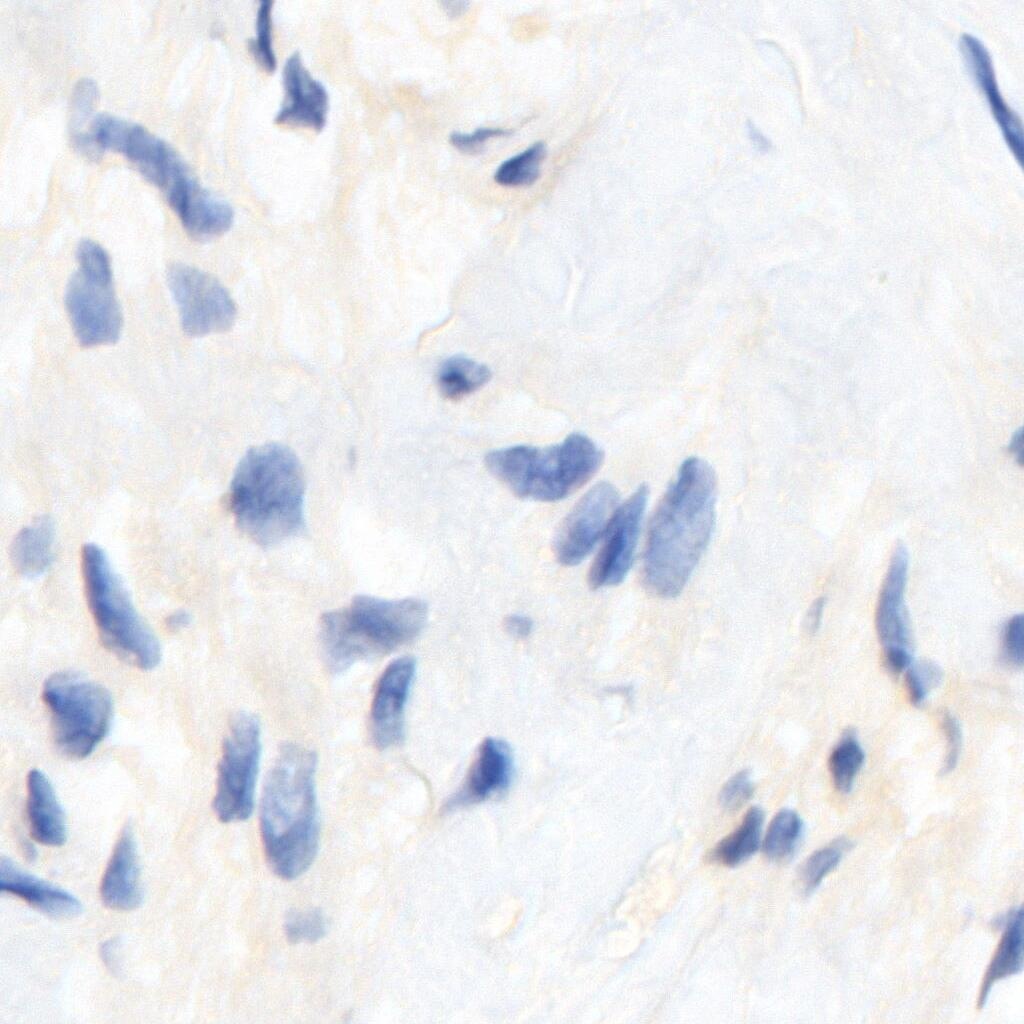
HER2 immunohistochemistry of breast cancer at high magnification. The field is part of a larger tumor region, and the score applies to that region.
The region is negative for HER2 by immunohistochemistry (score 0).